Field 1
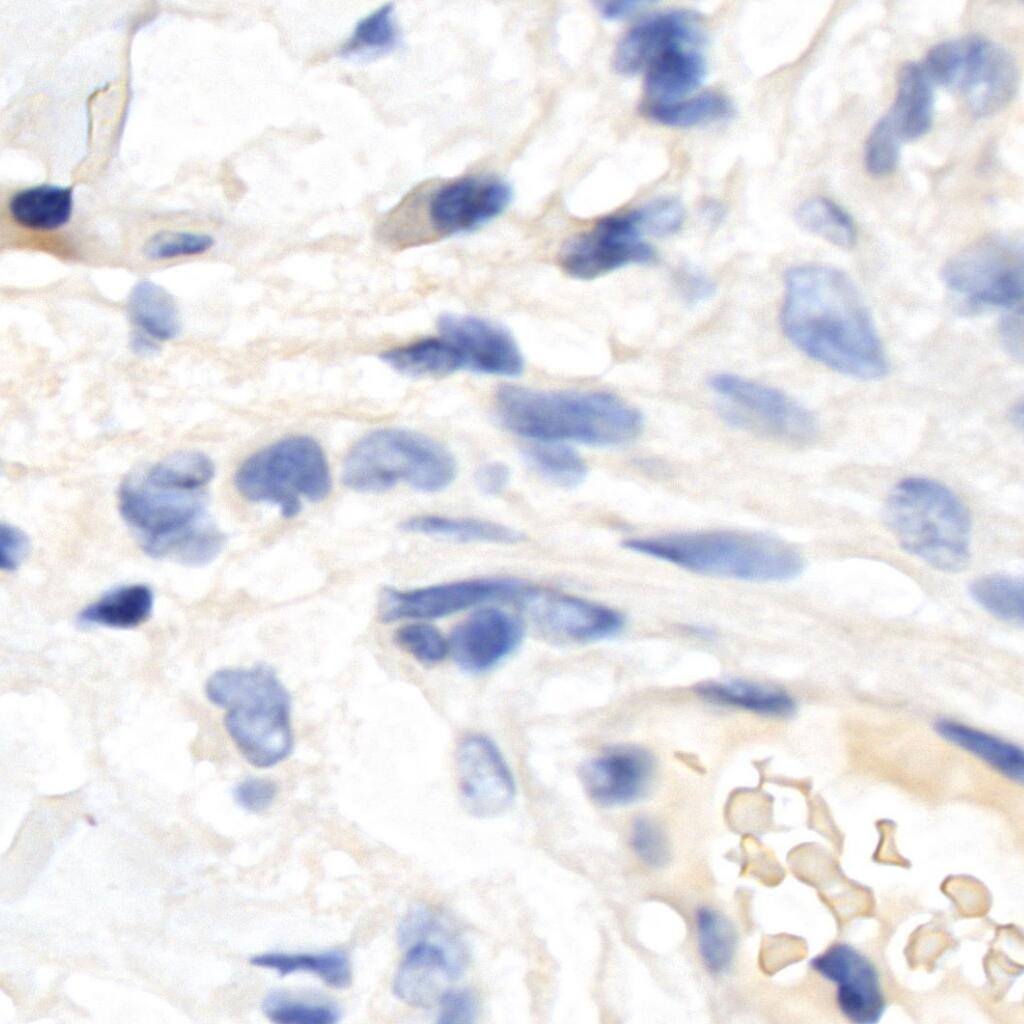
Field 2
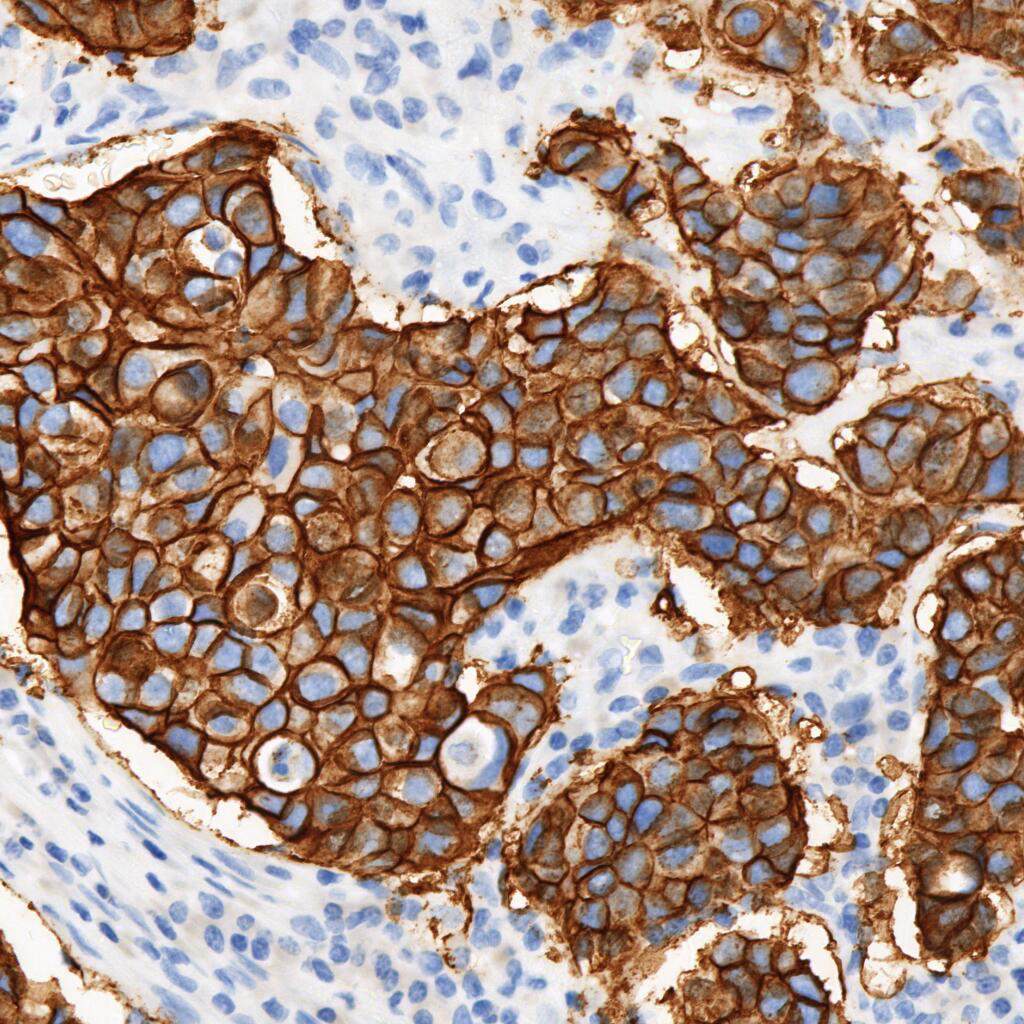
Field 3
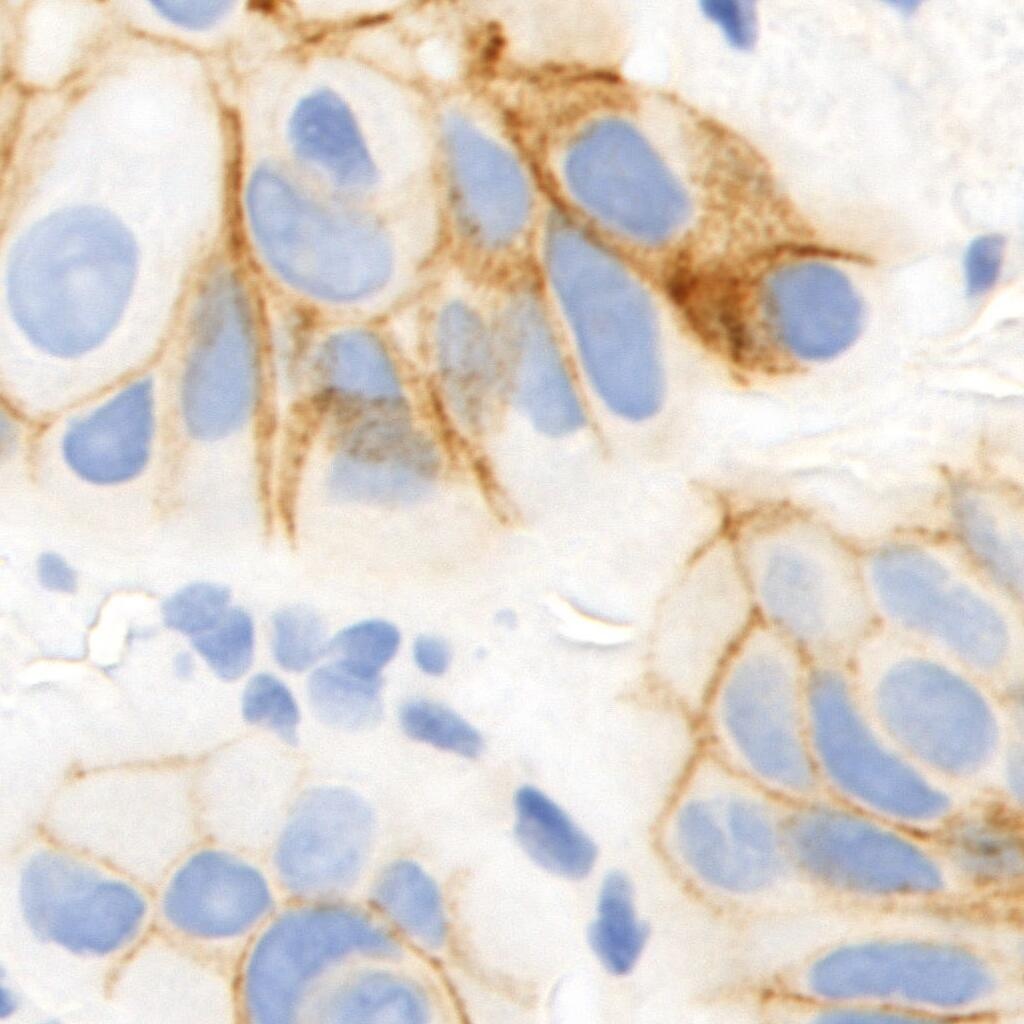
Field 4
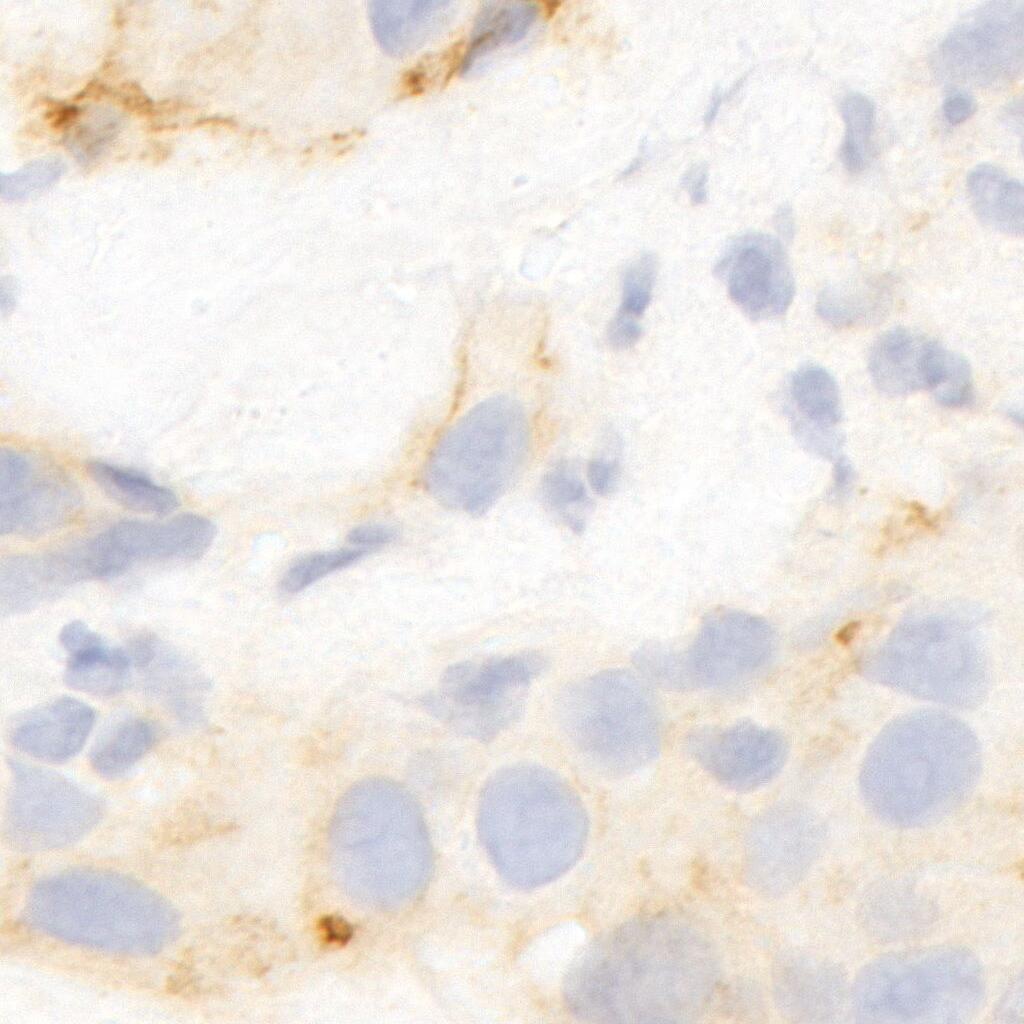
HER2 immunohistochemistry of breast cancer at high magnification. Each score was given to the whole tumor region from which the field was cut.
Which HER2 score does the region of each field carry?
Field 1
The region is negative for HER2 by immunohistochemistry (score 0).
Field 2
Region's HER2 IHC score: 3+, positive.
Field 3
HER2 score of the region: 2+, equivocal. This score means weak to moderate complete membrane staining in more than 10% of tumor cells.
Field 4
The region is negative for HER2 by immunohistochemistry (score 1+).